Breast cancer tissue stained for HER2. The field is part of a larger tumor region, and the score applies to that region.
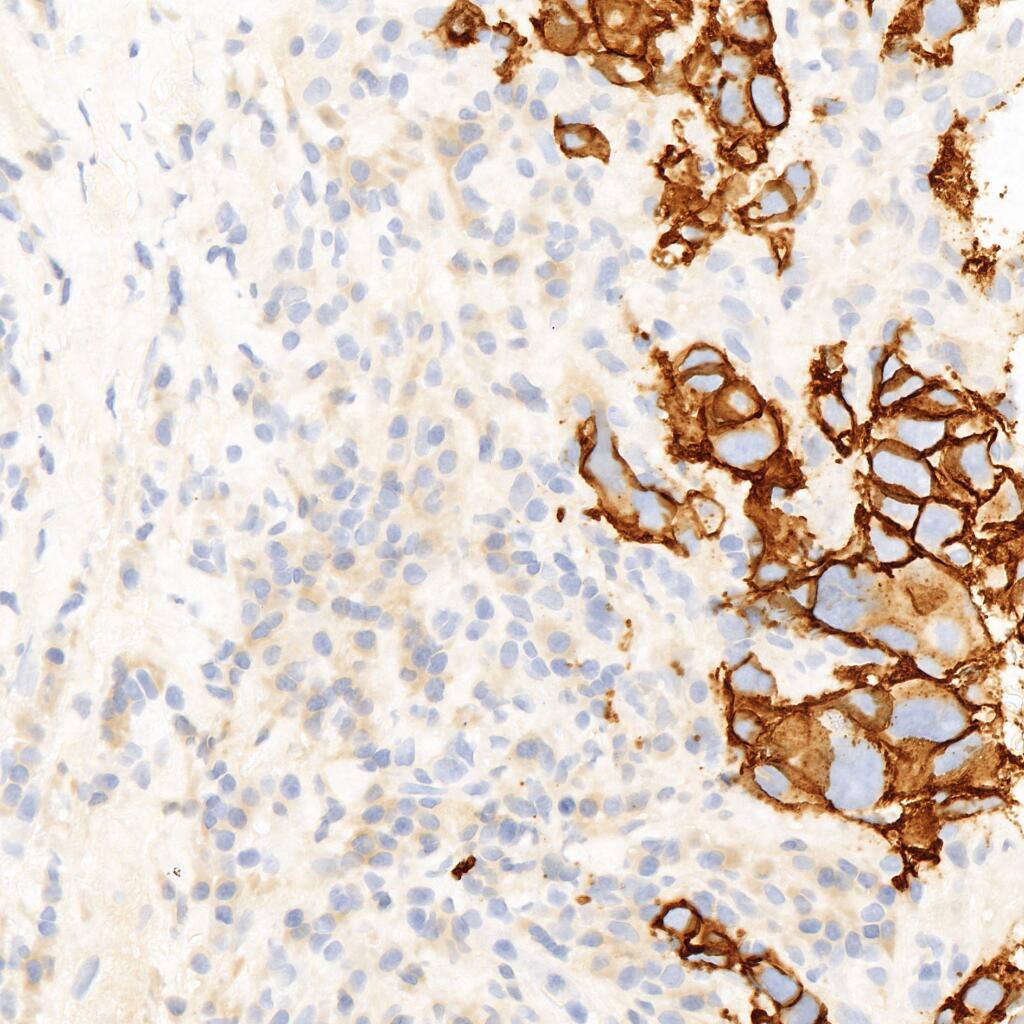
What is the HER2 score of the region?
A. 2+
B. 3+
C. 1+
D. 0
B. 3+